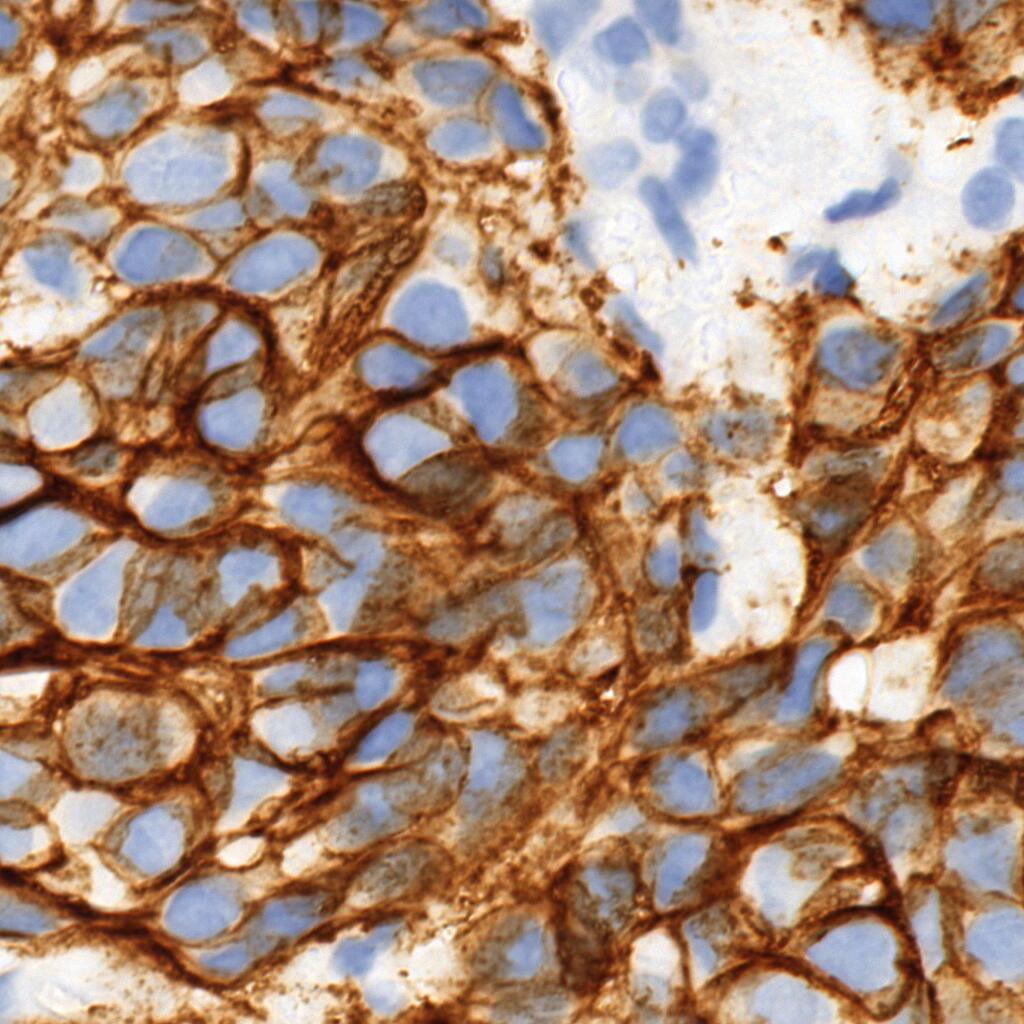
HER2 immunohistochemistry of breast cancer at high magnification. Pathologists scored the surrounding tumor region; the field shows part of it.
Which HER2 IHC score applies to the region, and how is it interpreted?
The region is positive for HER2 by immunohistochemistry (score 3+).